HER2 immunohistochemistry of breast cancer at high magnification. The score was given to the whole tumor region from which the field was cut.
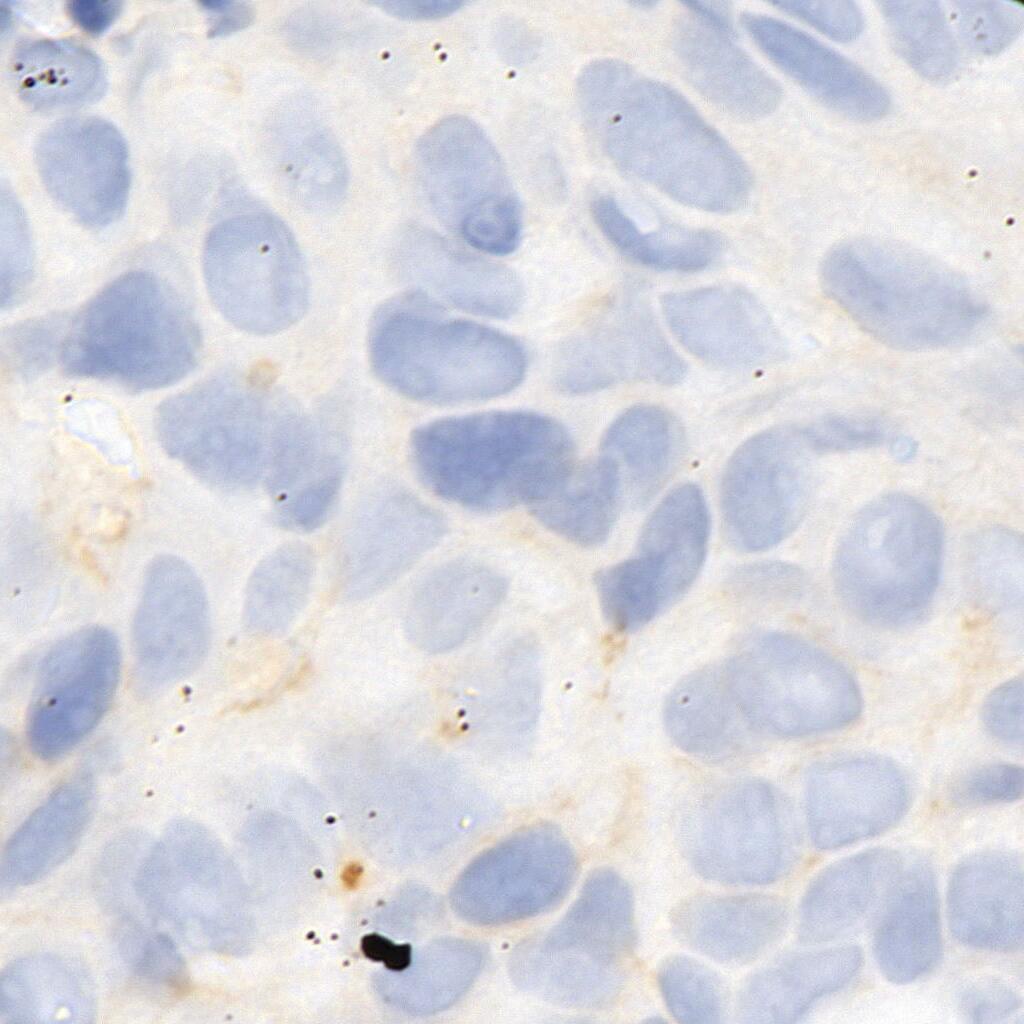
The region is negative for HER2 by immunohistochemistry (score 0).